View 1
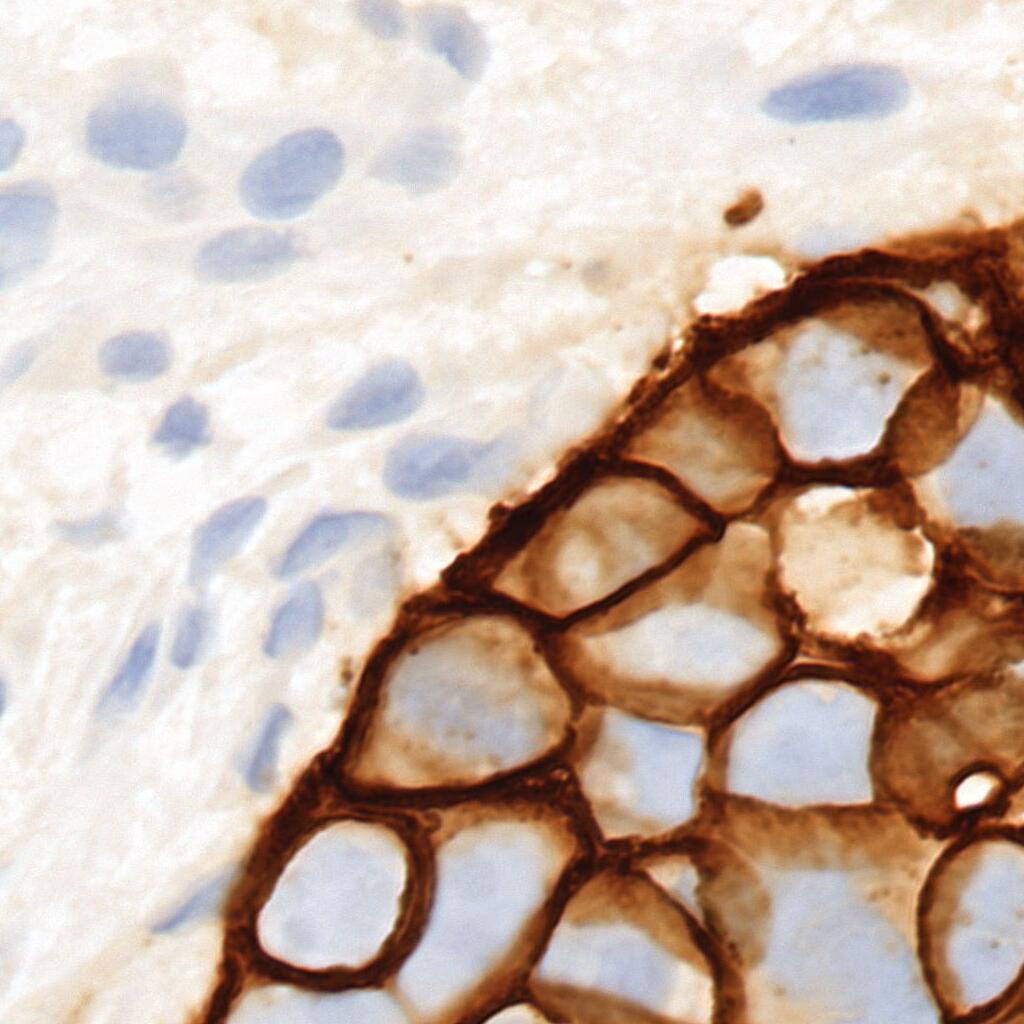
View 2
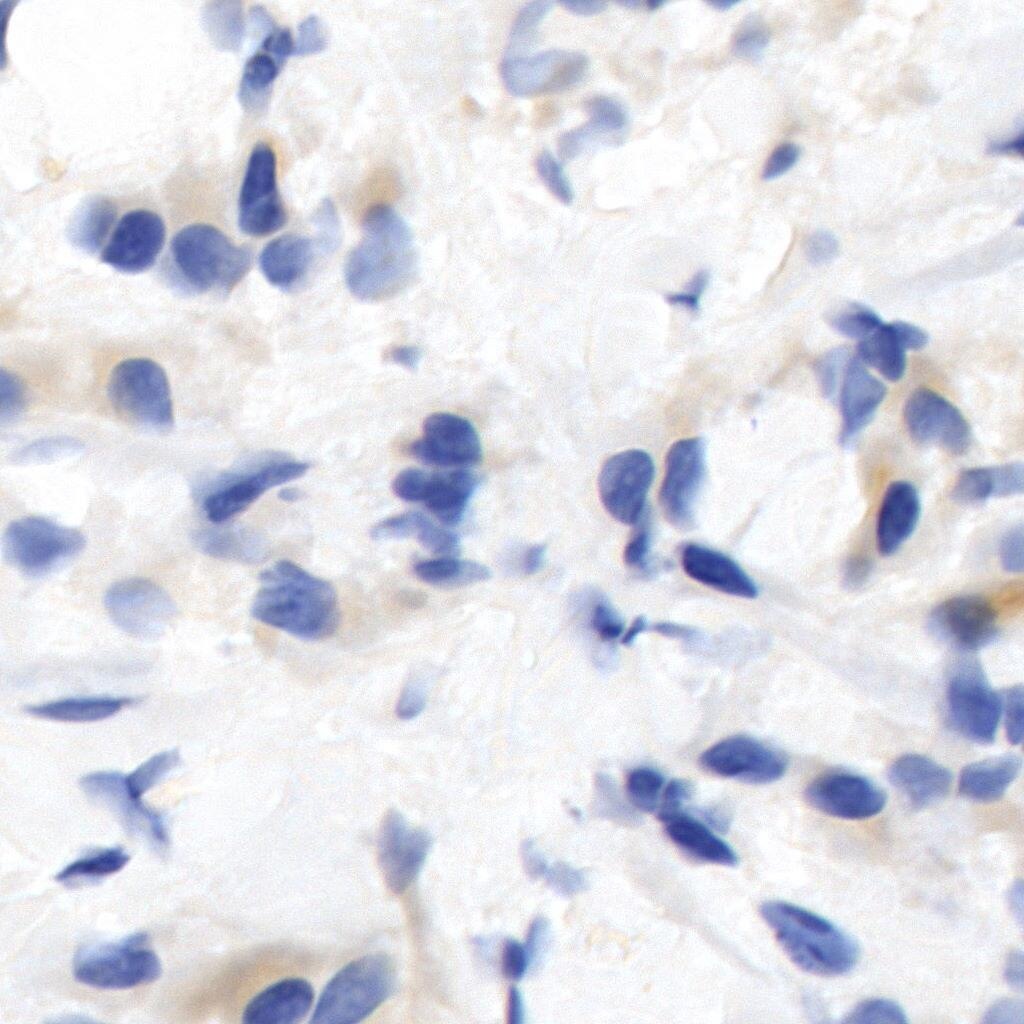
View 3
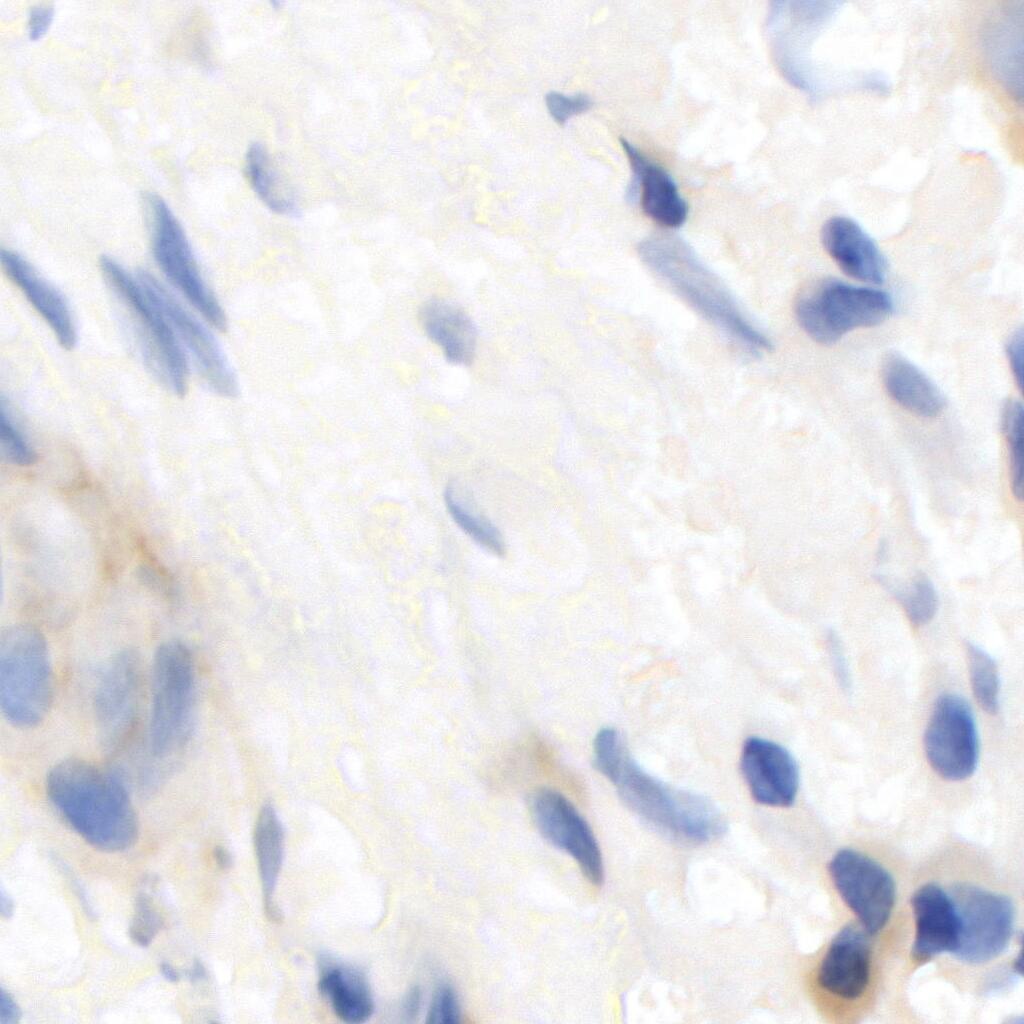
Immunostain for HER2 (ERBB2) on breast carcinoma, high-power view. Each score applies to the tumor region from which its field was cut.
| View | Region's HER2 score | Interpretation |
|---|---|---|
| 1 | 3+ | positive |
| 2 | 0 | negative |
| 3 | 1+ | negative |